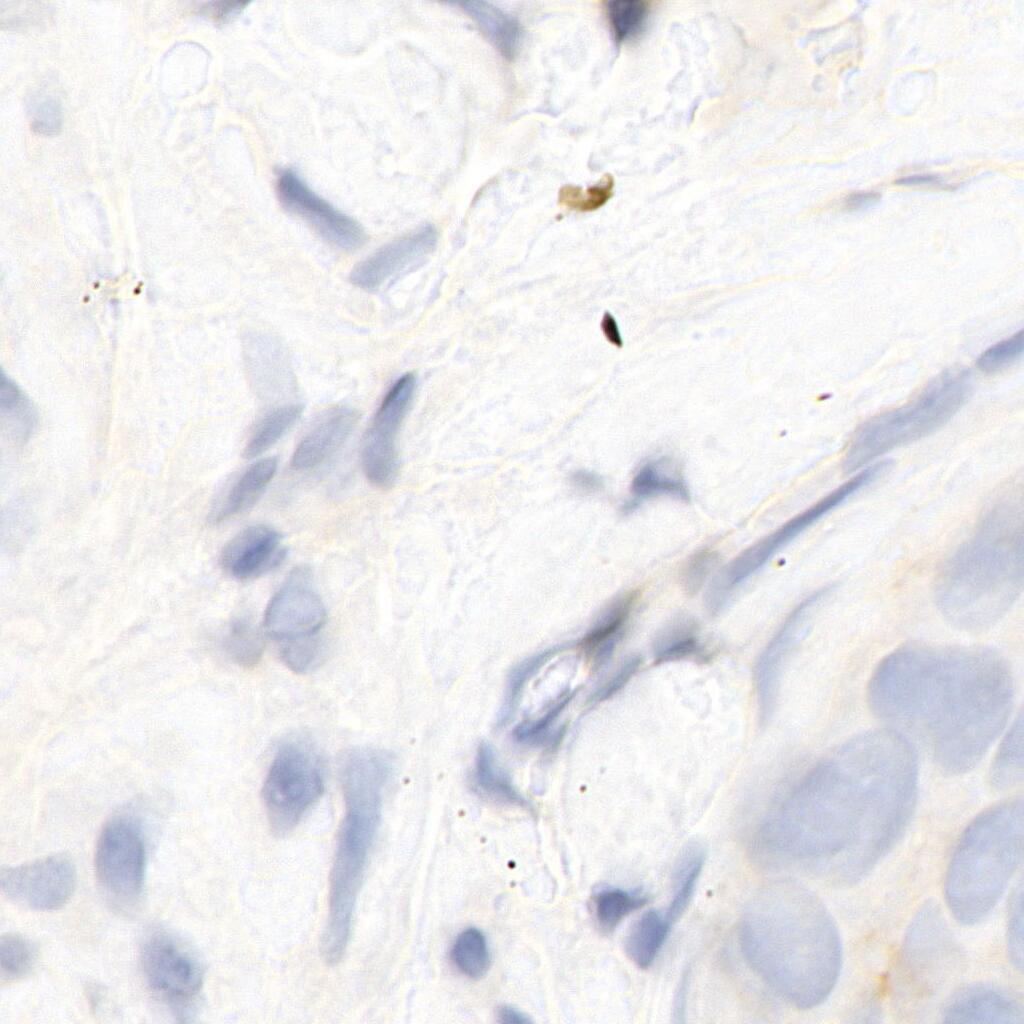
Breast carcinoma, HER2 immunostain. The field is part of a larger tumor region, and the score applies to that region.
HER2 score of the region: 0
Interpretation: negative